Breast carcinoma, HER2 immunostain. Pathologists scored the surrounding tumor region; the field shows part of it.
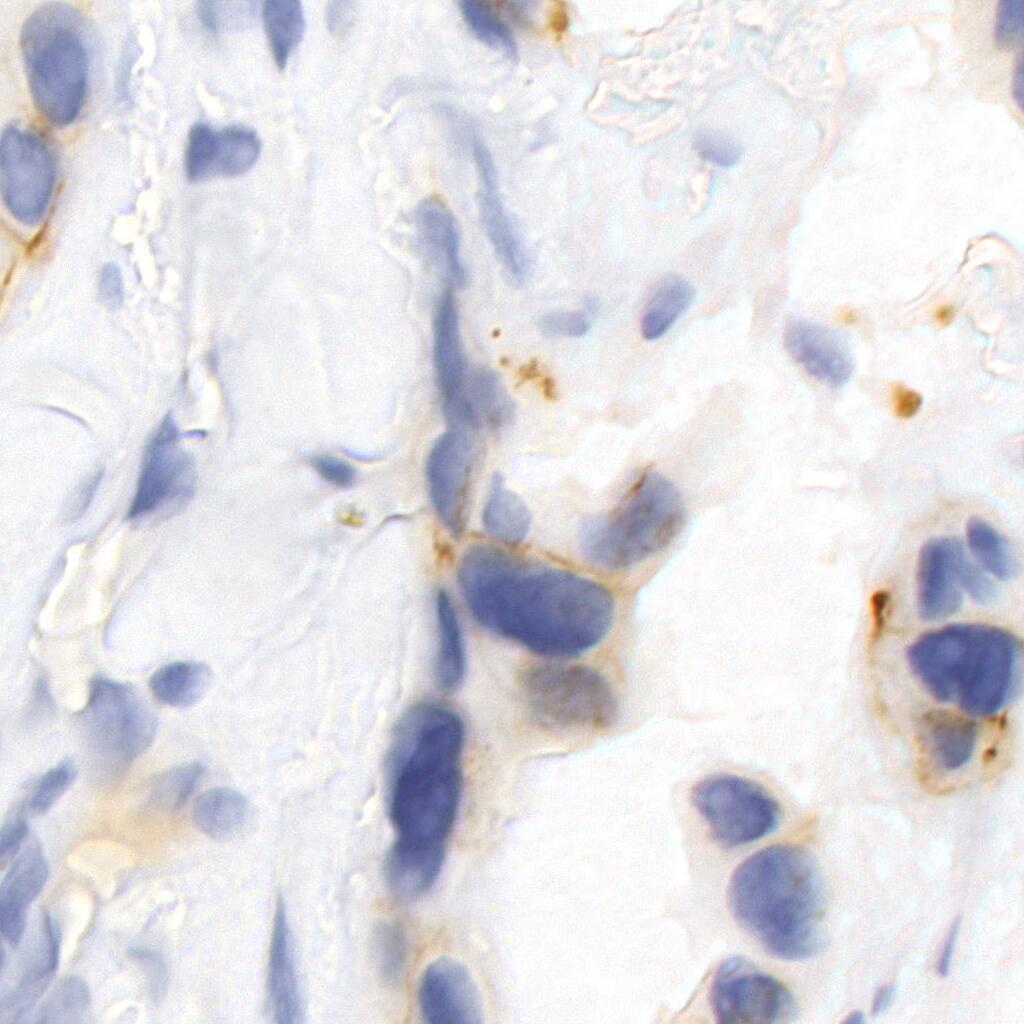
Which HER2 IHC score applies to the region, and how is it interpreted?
The region scores 1+, which is negative.